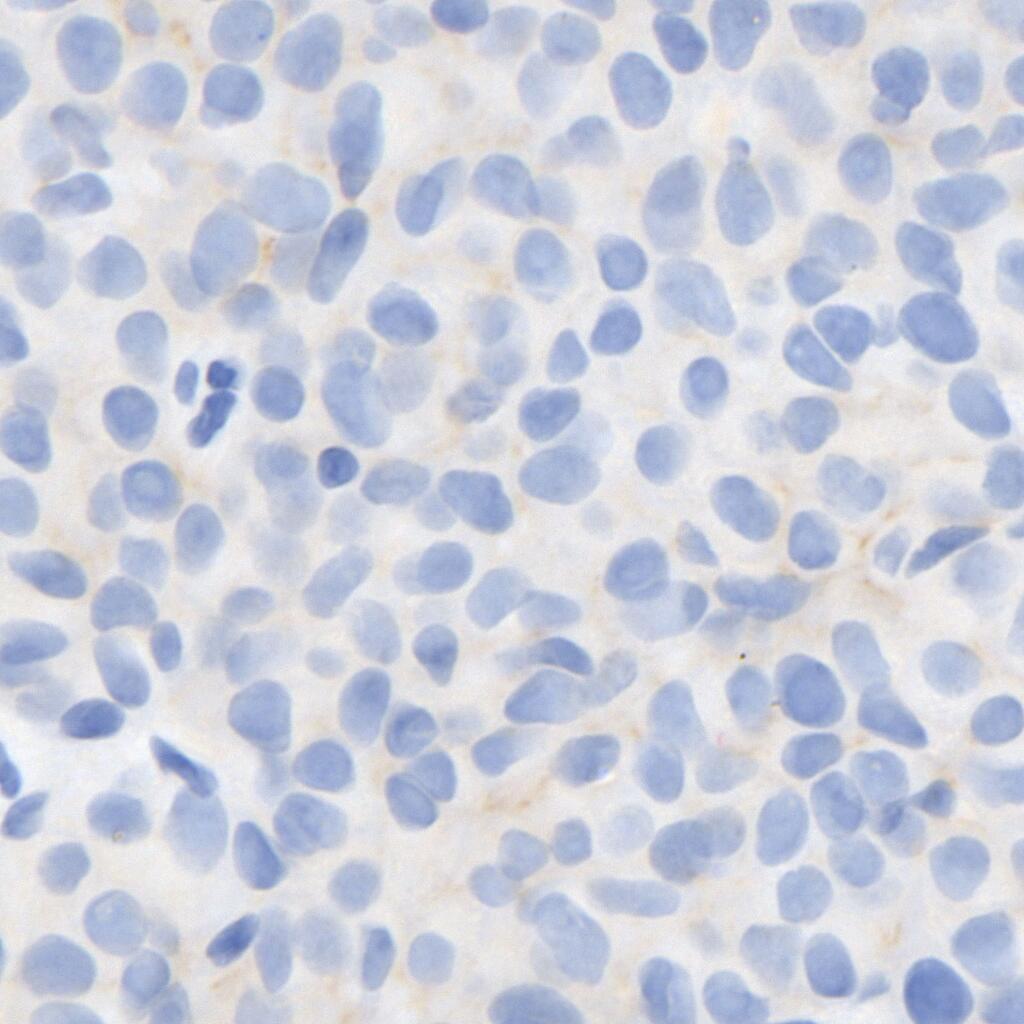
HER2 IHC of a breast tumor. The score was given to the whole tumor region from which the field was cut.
HER2 score of the region: 0
Interpretation: negative